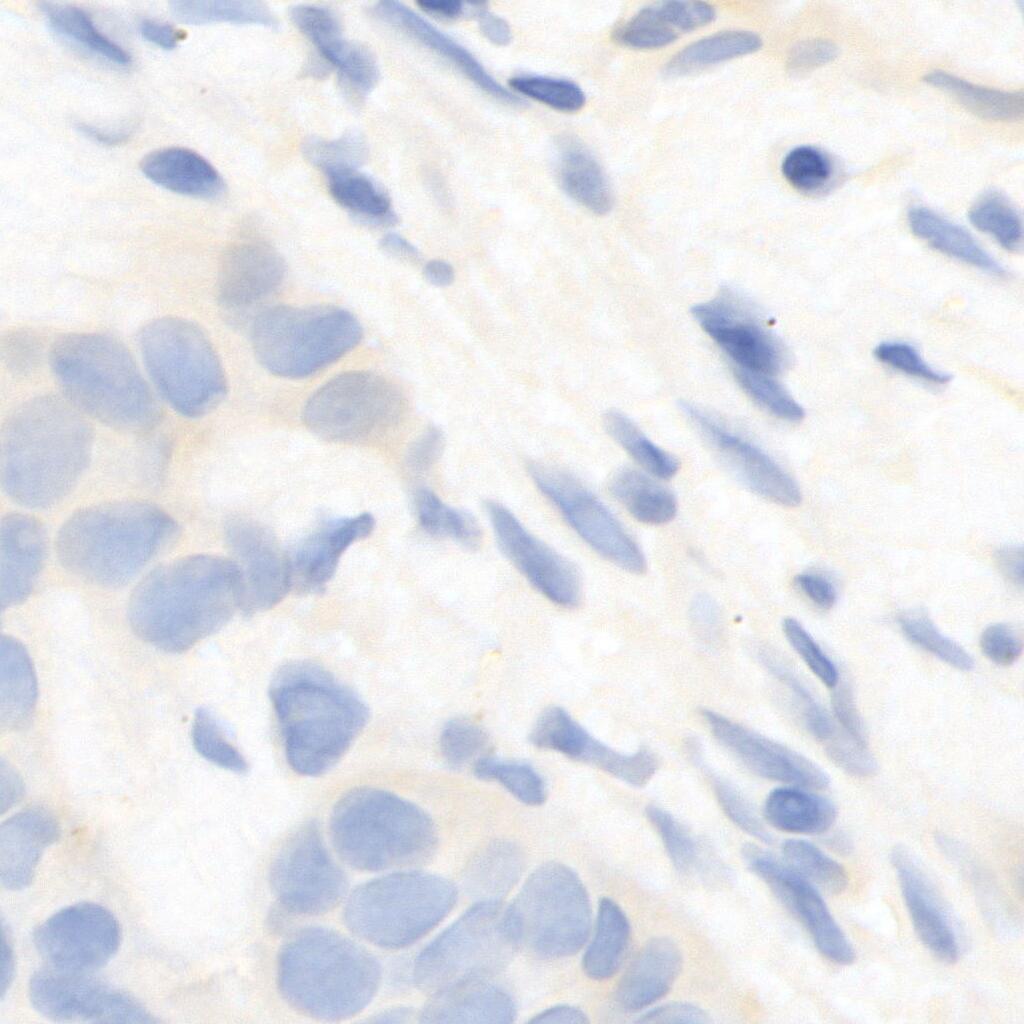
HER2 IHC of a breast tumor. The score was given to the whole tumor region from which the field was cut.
The region scores 0, which is negative.